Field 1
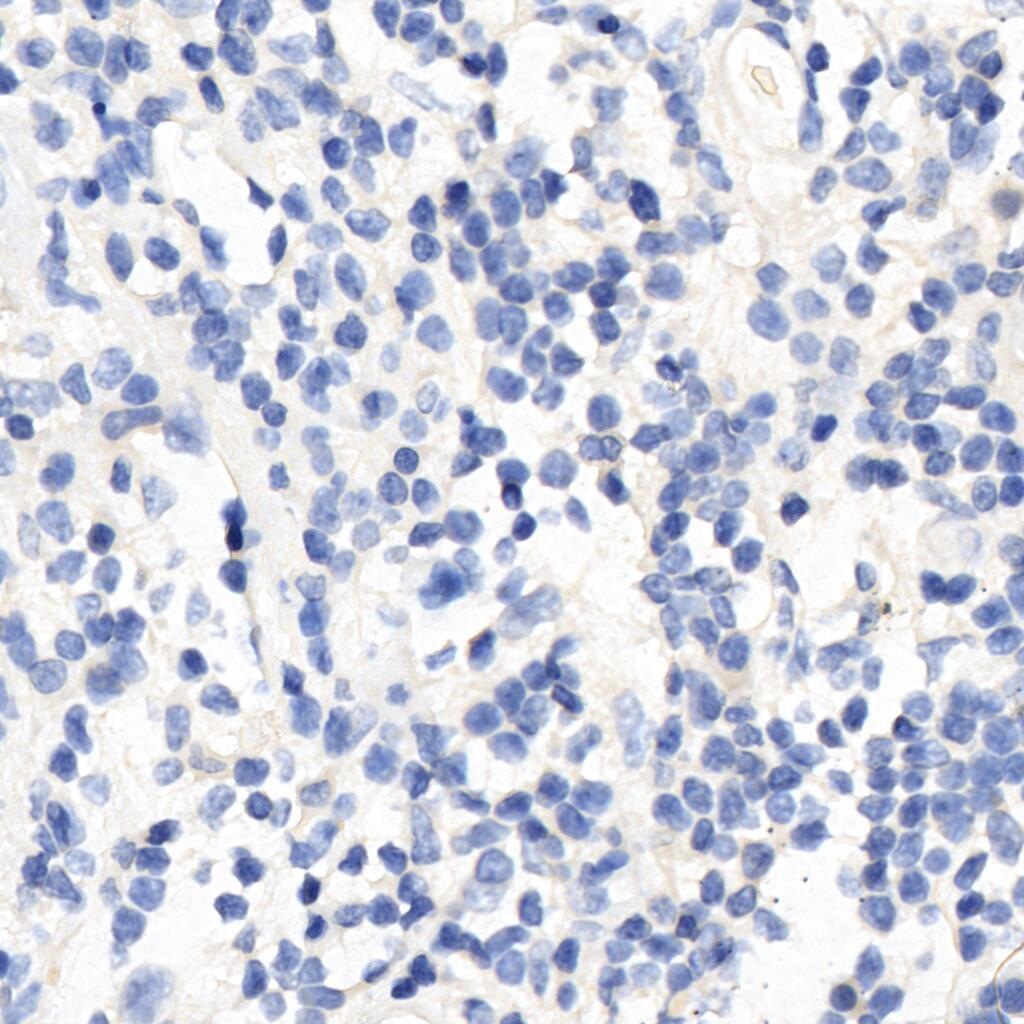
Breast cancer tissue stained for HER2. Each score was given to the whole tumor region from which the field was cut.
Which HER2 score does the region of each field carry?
The region scores 0, which is negative.
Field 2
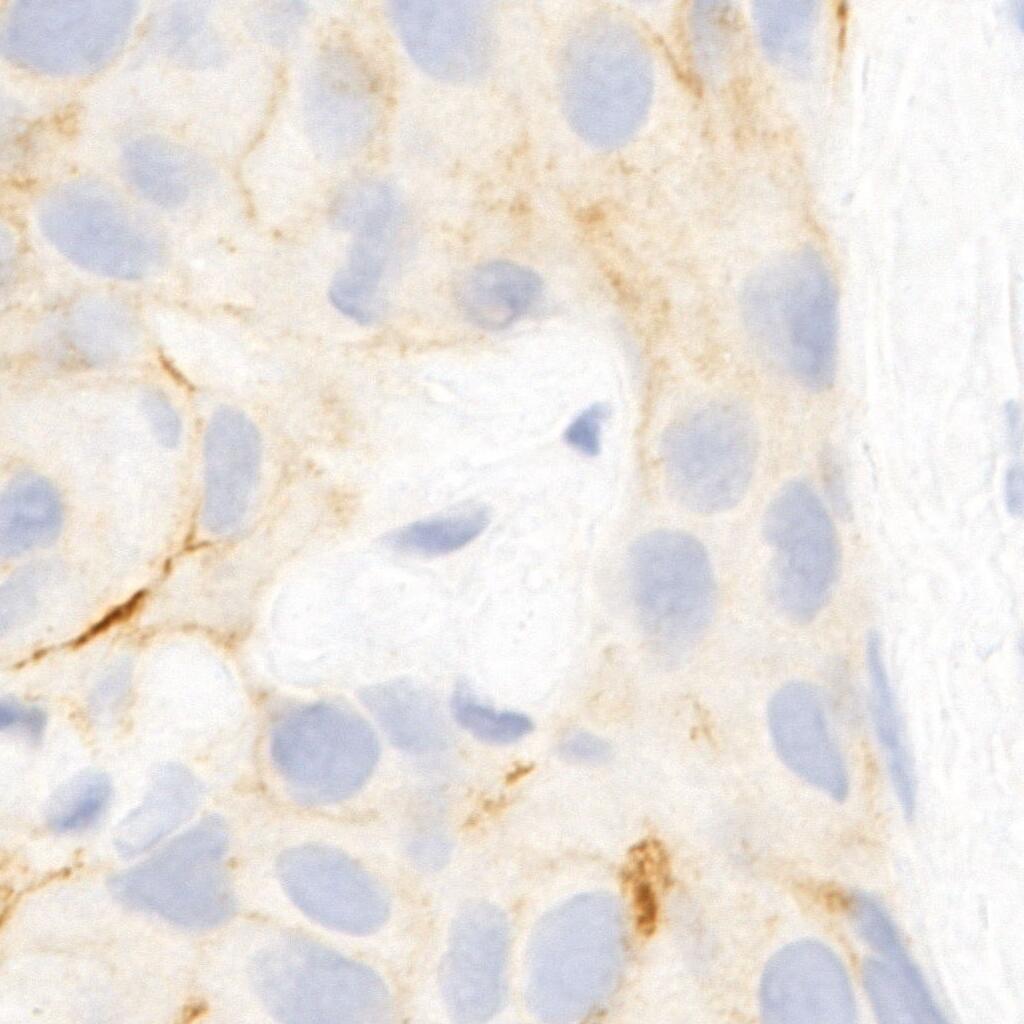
HER2 score of the region: 1+, negative. This score means faint or weak, incomplete membrane staining.
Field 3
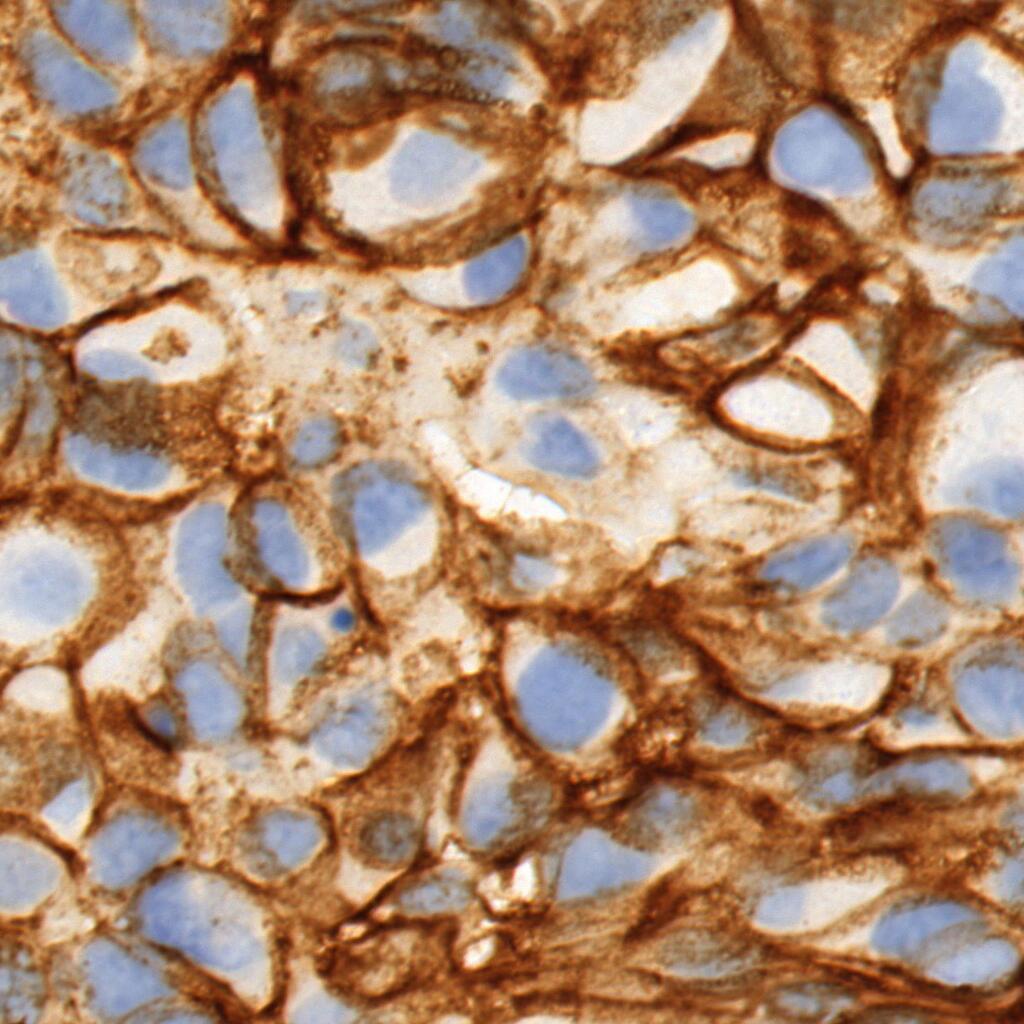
The region is positive for HER2 by immunohistochemistry (score 3+).
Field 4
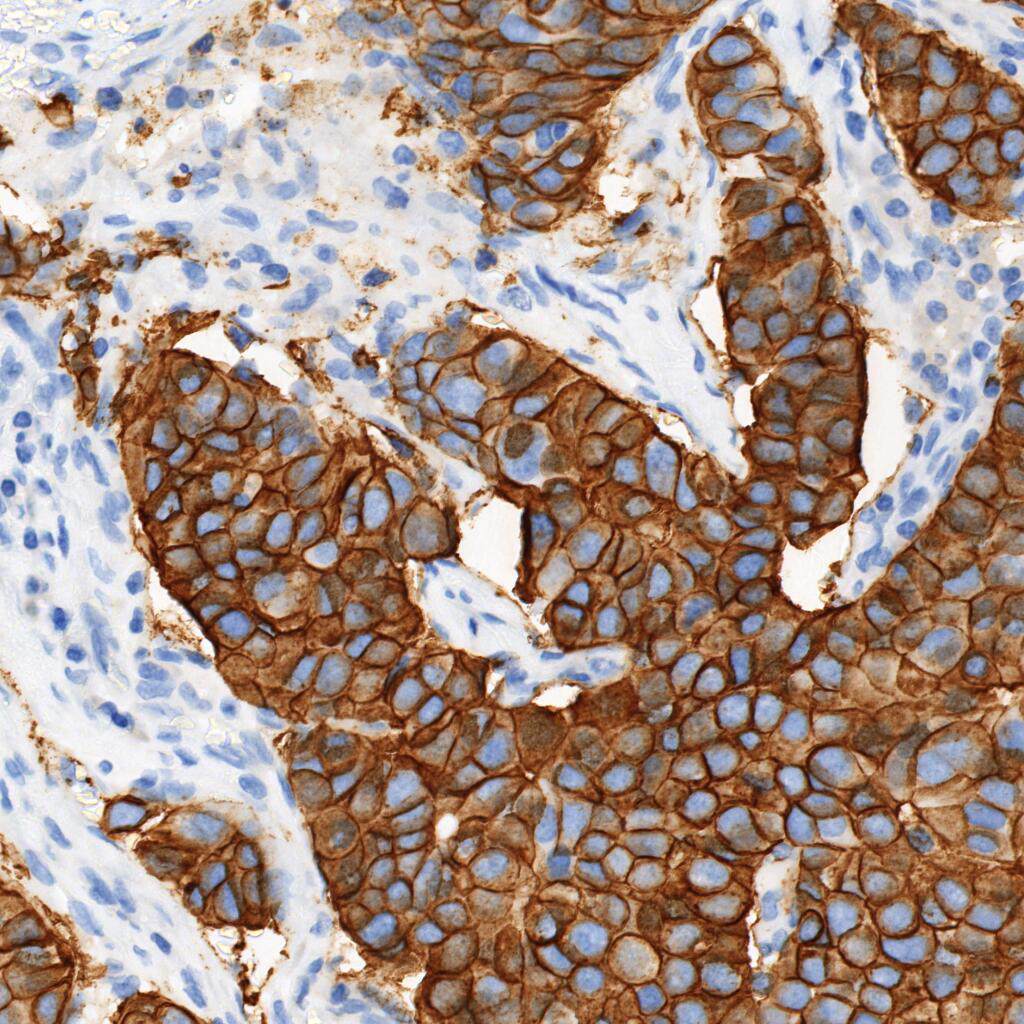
Region's HER2 IHC score: 3+, positive. This score means intense, complete circumferential membrane staining in over 10% of tumor cells.